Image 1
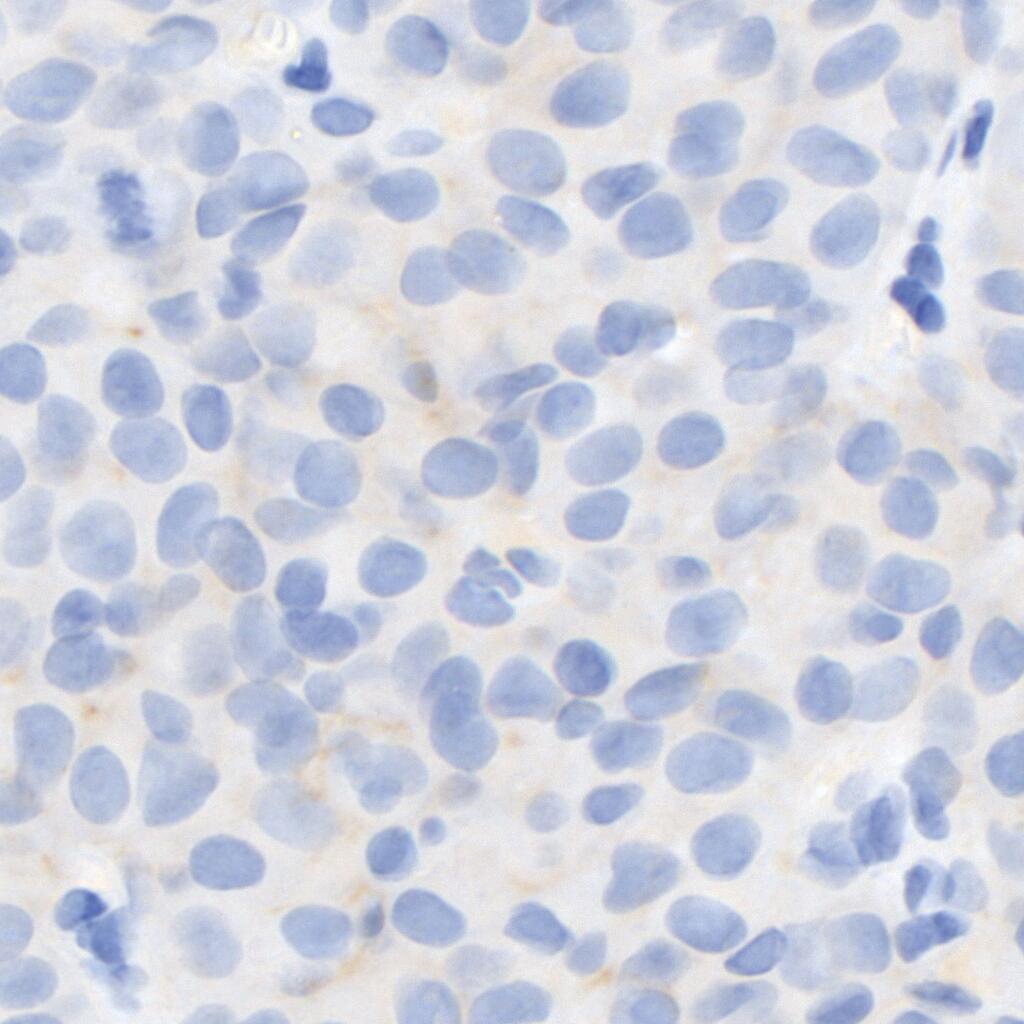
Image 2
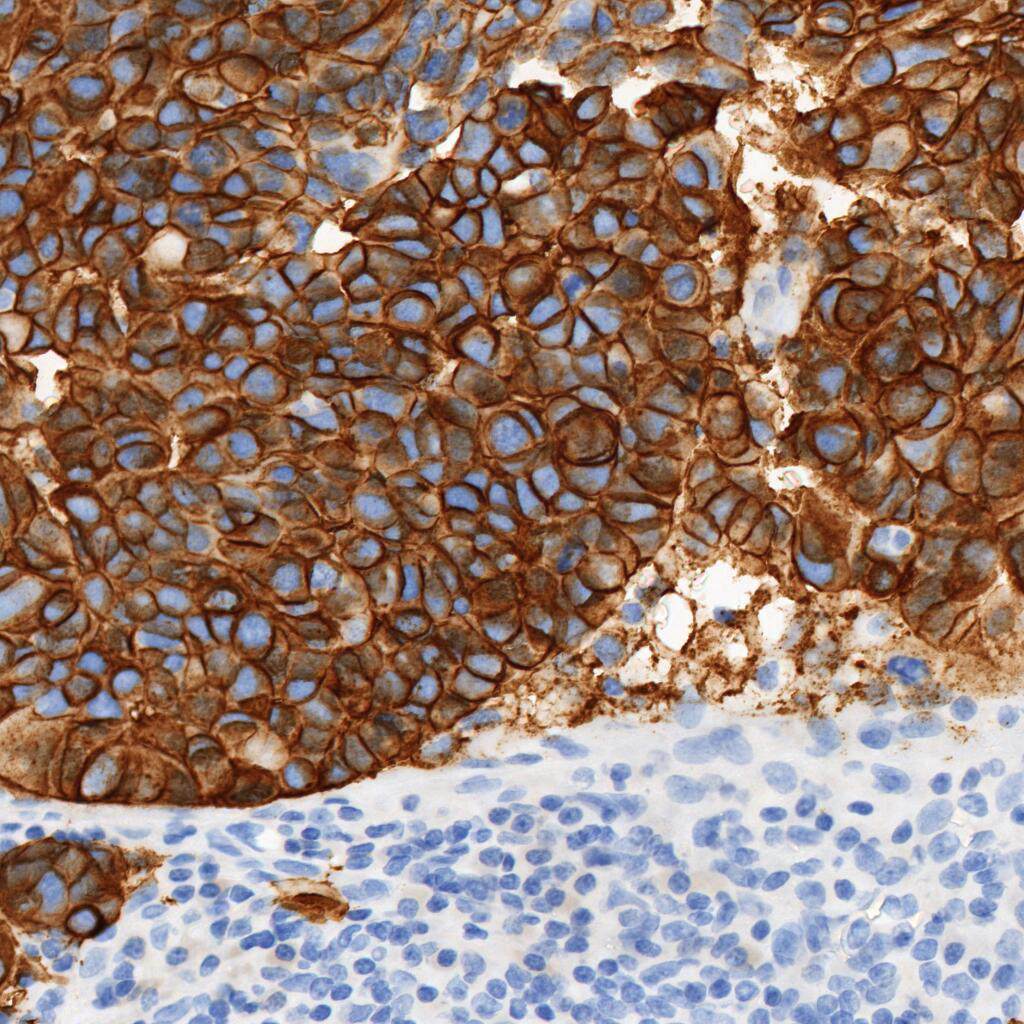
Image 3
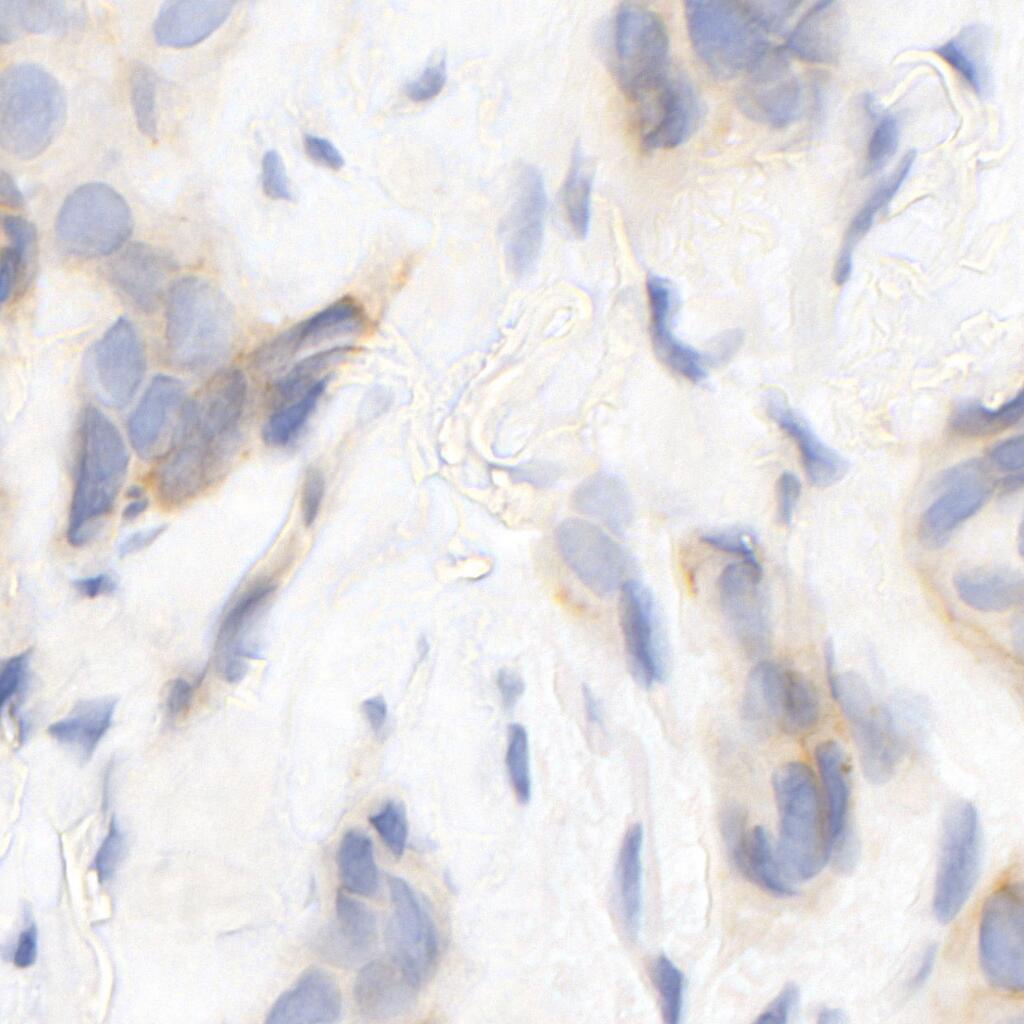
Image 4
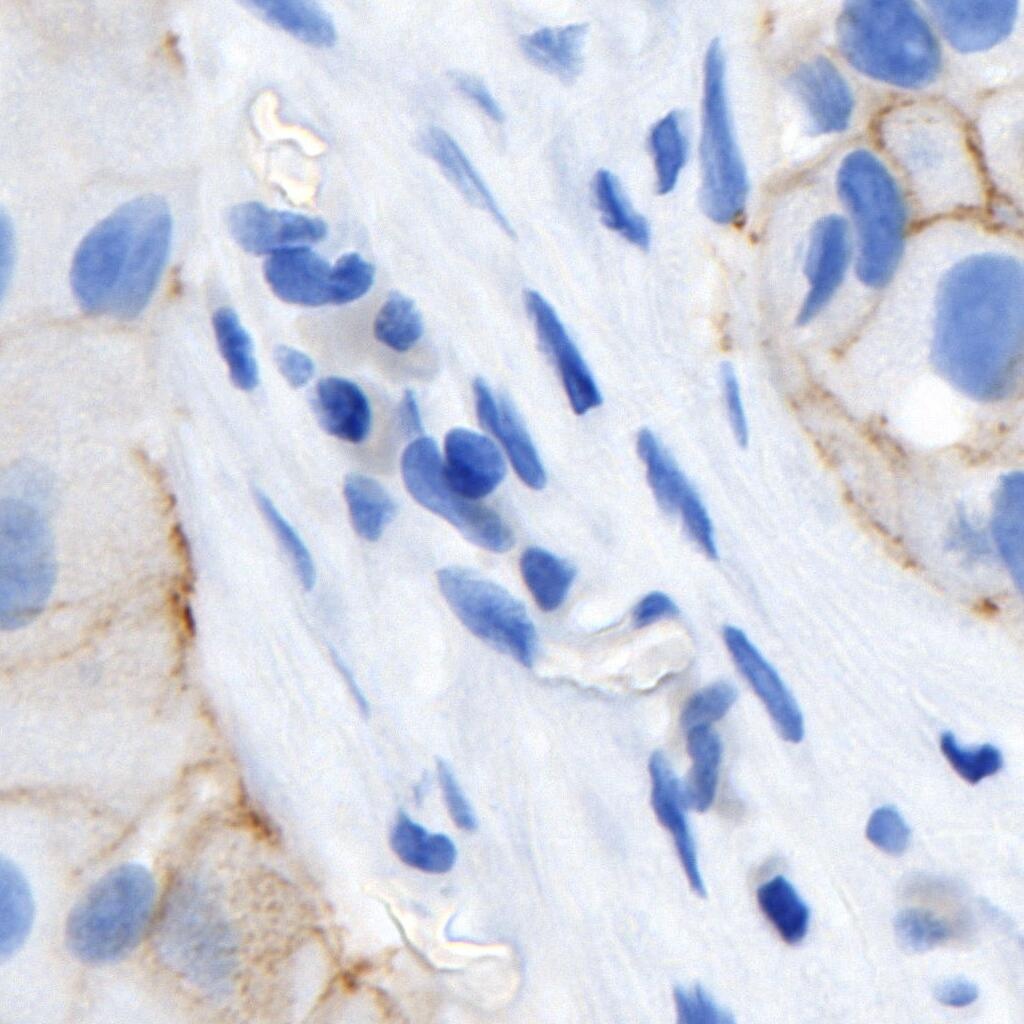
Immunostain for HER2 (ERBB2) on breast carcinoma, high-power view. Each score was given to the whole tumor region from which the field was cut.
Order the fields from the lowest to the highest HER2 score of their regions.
Image 1 (0), Image 3 (1+), Image 4 (2+), Image 2 (3+).
Image 1: negative.
Image 2: positive.
Image 3: negative.
Image 4: equivocal.